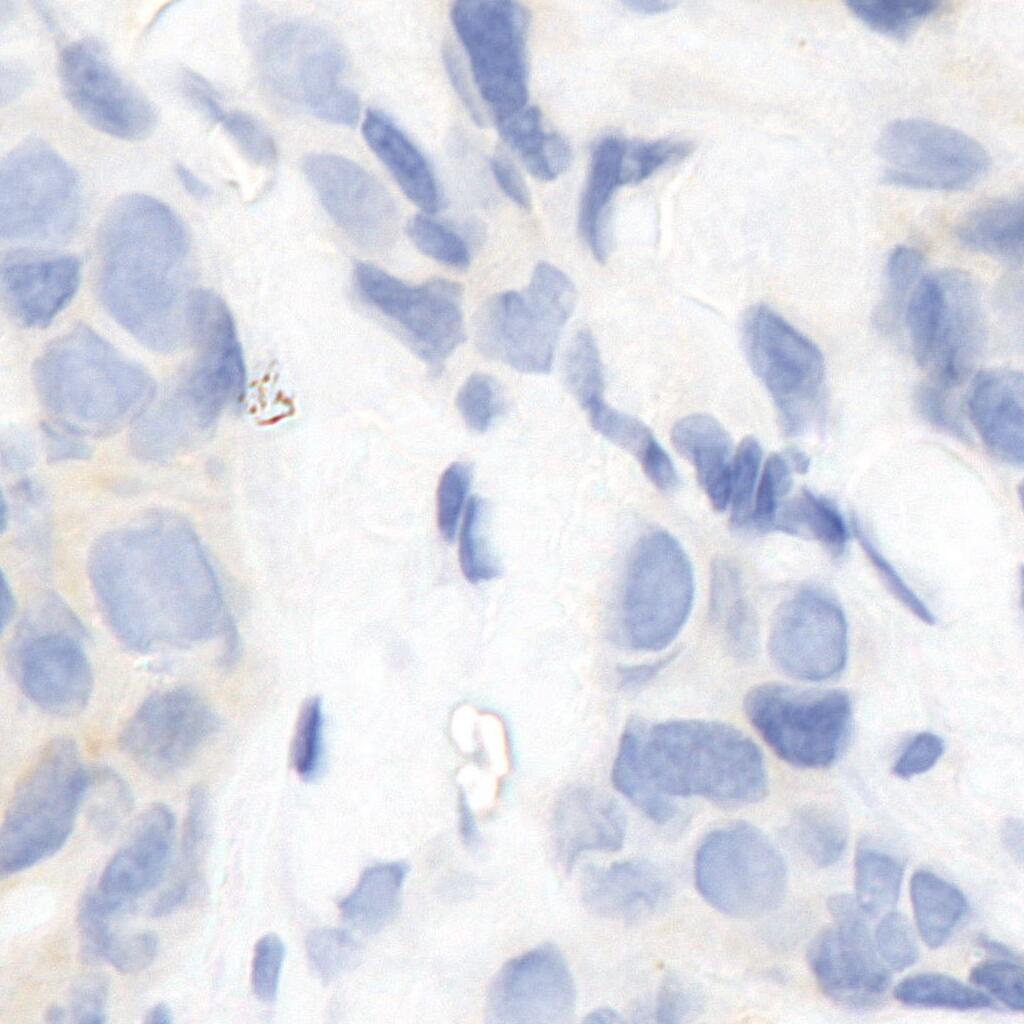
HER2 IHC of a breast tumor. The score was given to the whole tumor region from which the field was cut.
The region is negative for HER2 by immunohistochemistry (score 0). One field does not decide a patient's score, which is read over all tumor cells in the specimen.